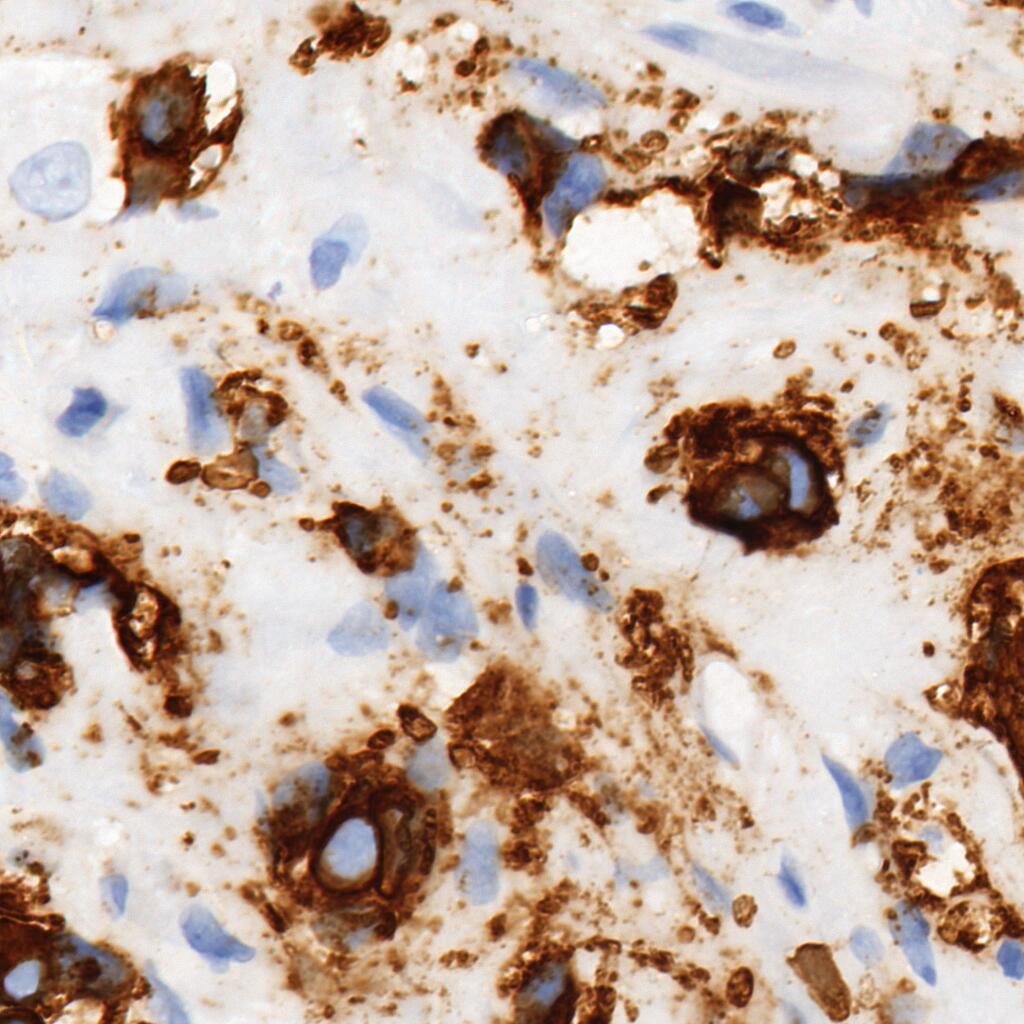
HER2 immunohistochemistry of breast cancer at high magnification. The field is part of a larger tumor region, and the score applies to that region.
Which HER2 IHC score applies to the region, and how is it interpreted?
Region's HER2 IHC score: 3+, positive. This score means strong, complete circumferential membrane staining in more than 10% of tumor cells.